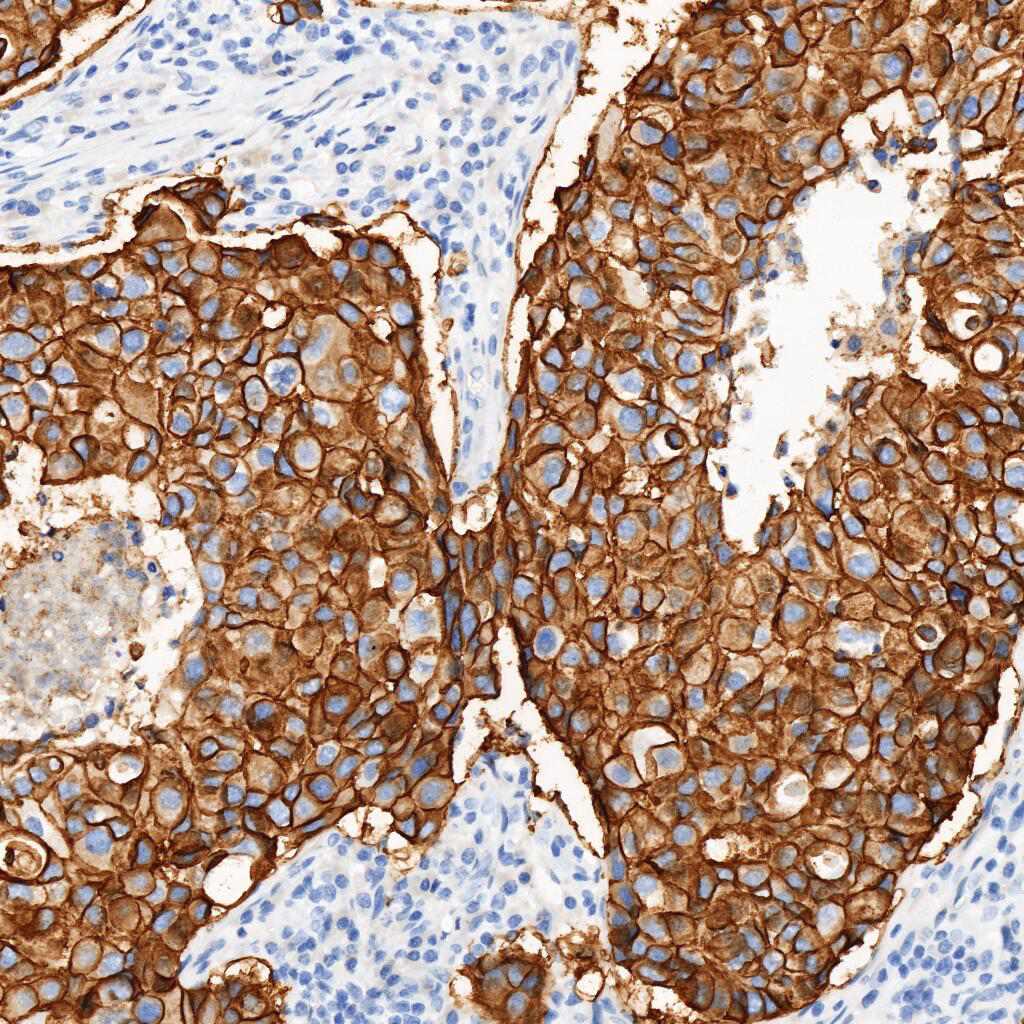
Breast cancer tissue stained for HER2.
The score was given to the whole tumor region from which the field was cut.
HER2 score of the region: 3+
Interpretation: positive